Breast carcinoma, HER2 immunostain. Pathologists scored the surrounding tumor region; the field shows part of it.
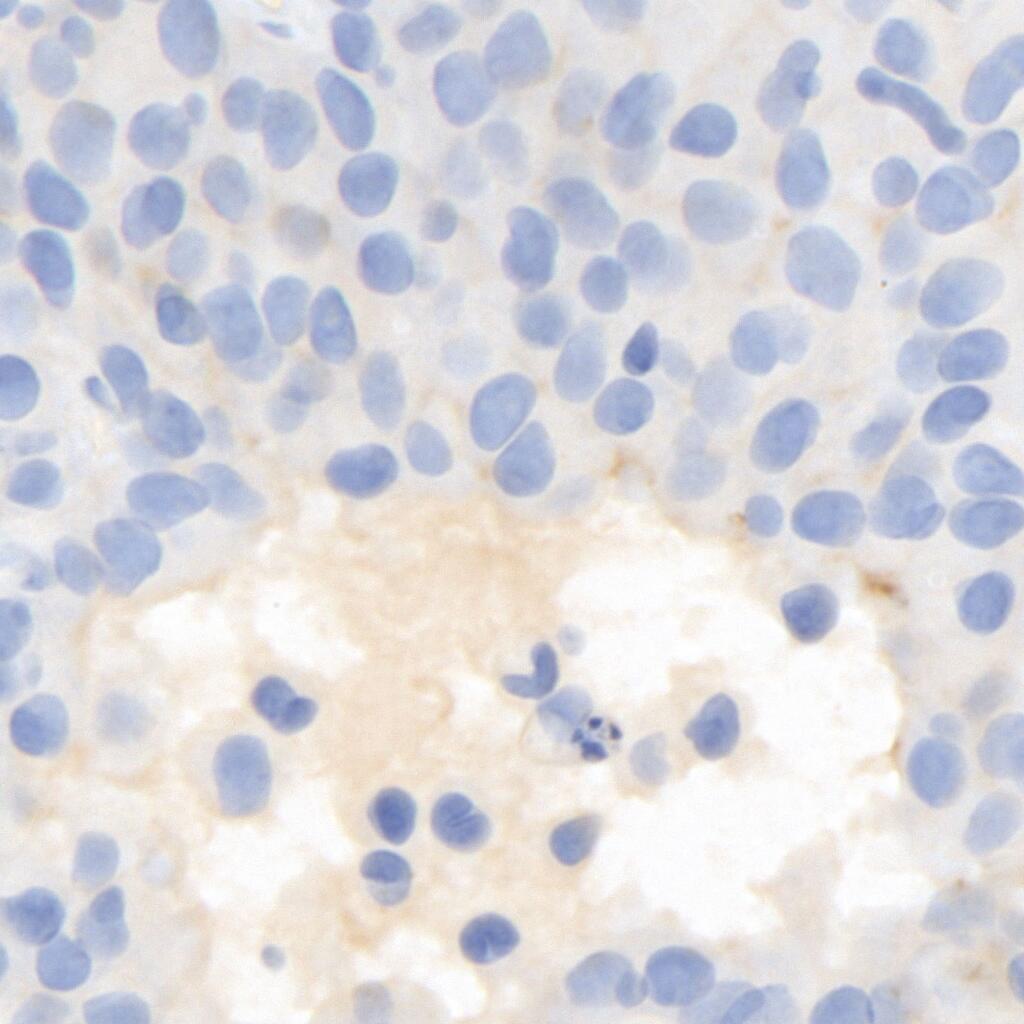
IHC score of the tumor region: 0
Interpretation: negative